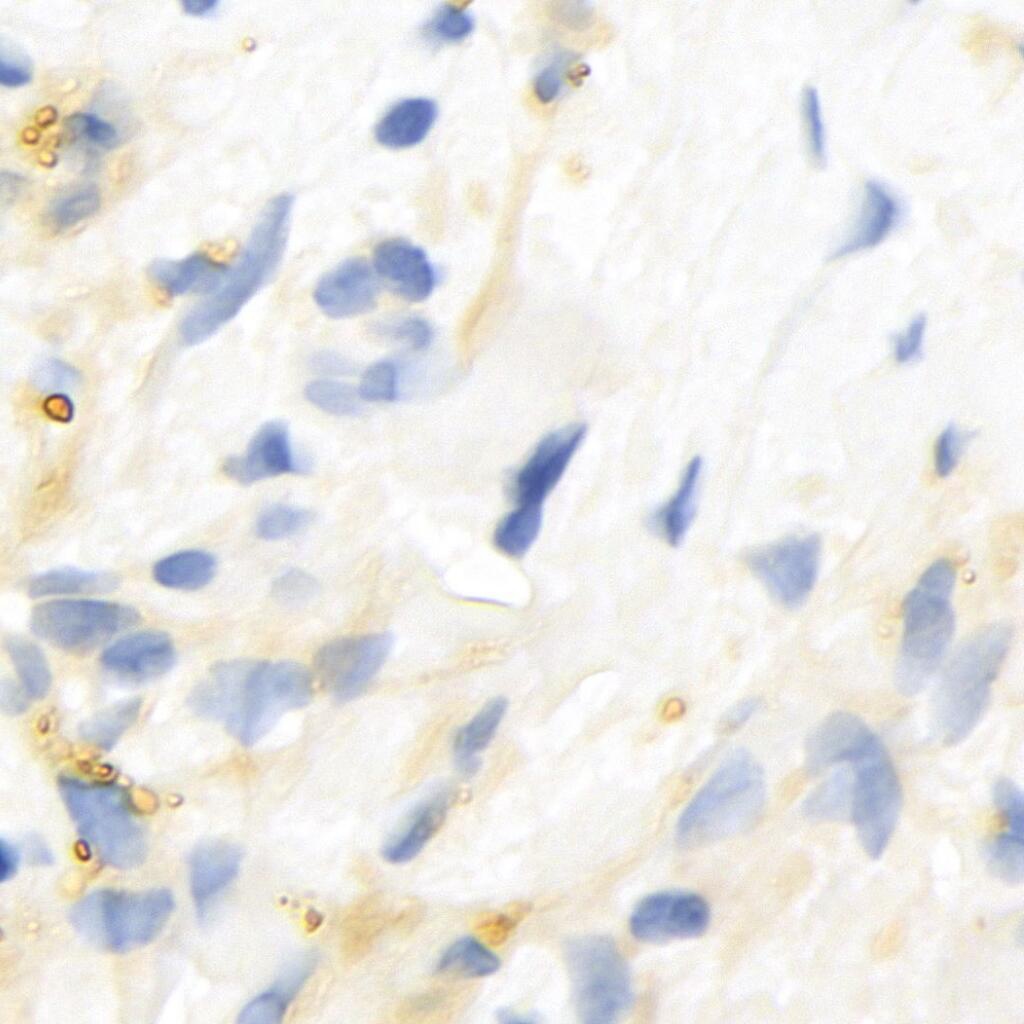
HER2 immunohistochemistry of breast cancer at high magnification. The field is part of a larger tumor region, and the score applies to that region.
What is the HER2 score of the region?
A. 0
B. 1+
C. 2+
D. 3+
A. 0